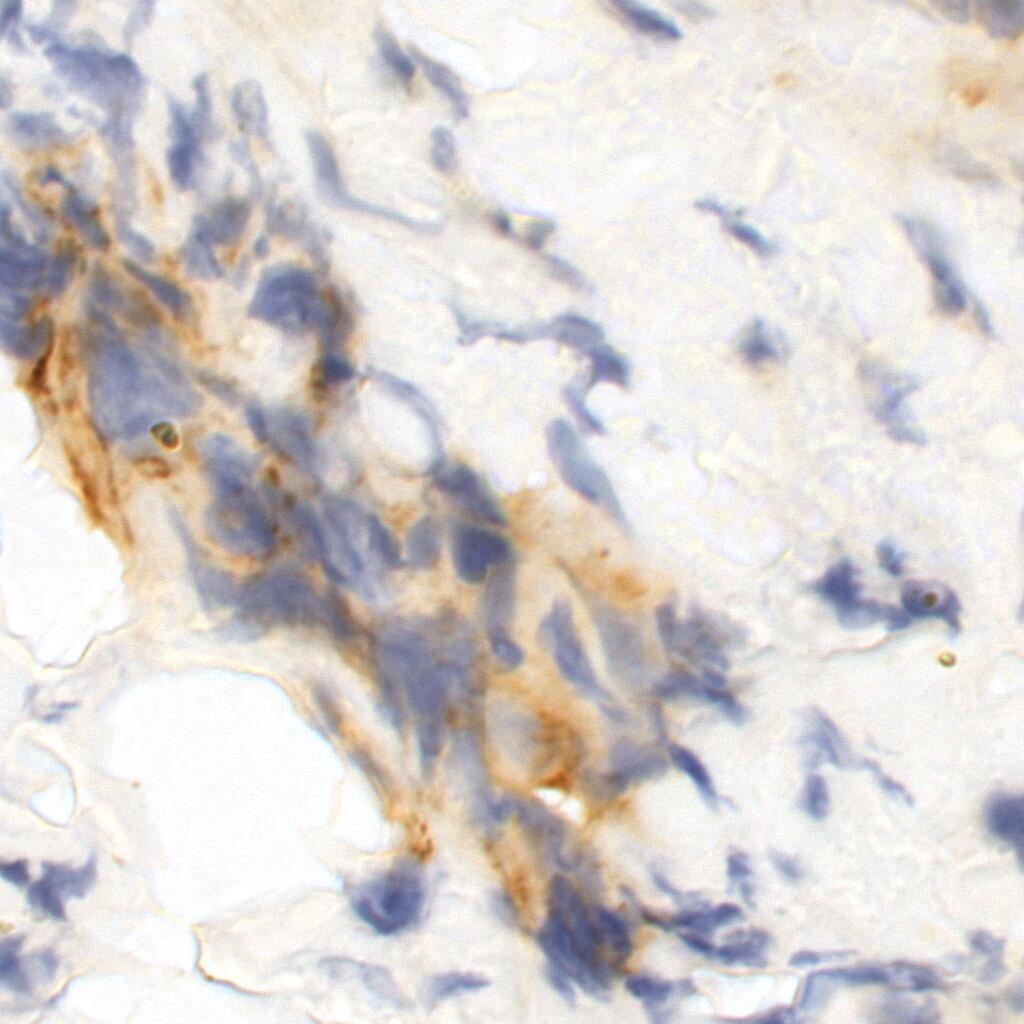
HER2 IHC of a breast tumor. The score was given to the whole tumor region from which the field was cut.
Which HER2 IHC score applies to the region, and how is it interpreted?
HER2 score of the region: 1+, negative.